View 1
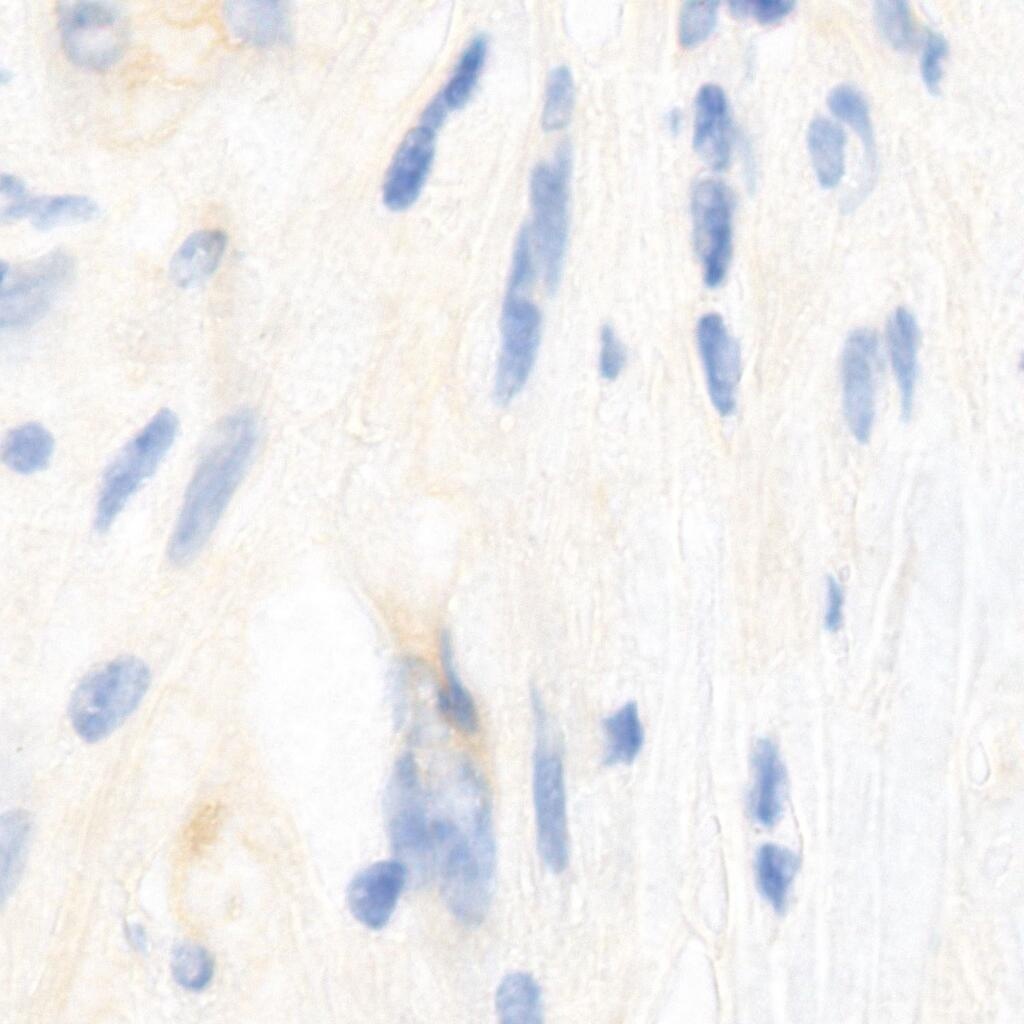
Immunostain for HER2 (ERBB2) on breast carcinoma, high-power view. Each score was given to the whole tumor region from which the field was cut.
Region's HER2 IHC score: 0
Interpretation: negative
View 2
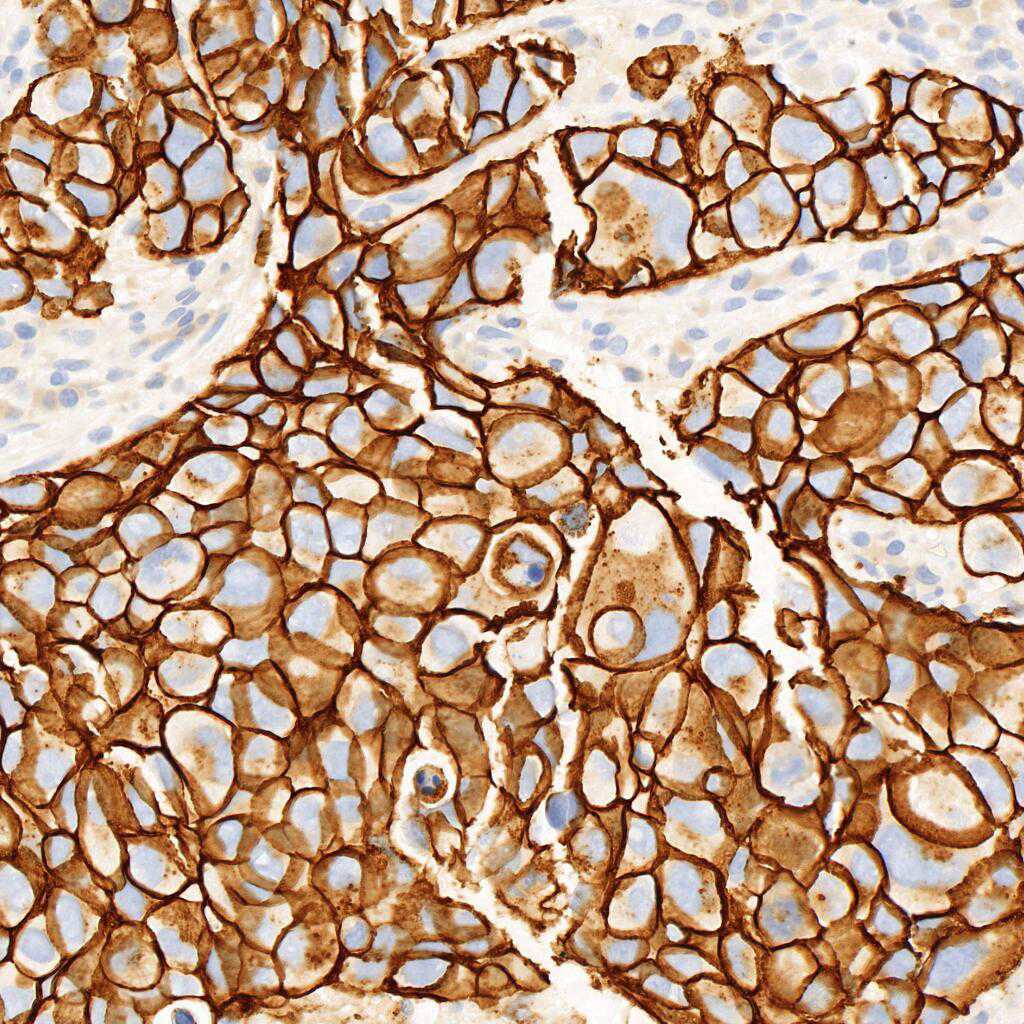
HER2 score of the region: 3+
Interpretation: positive